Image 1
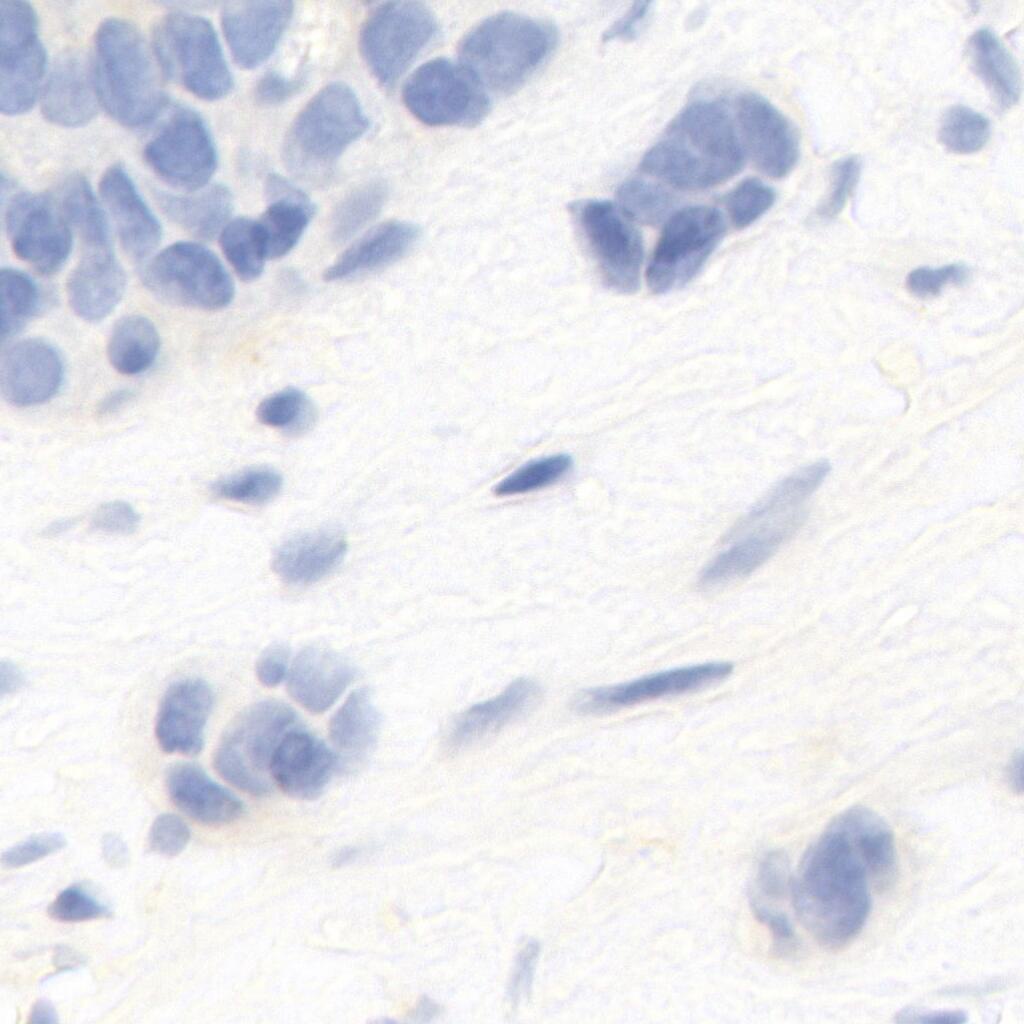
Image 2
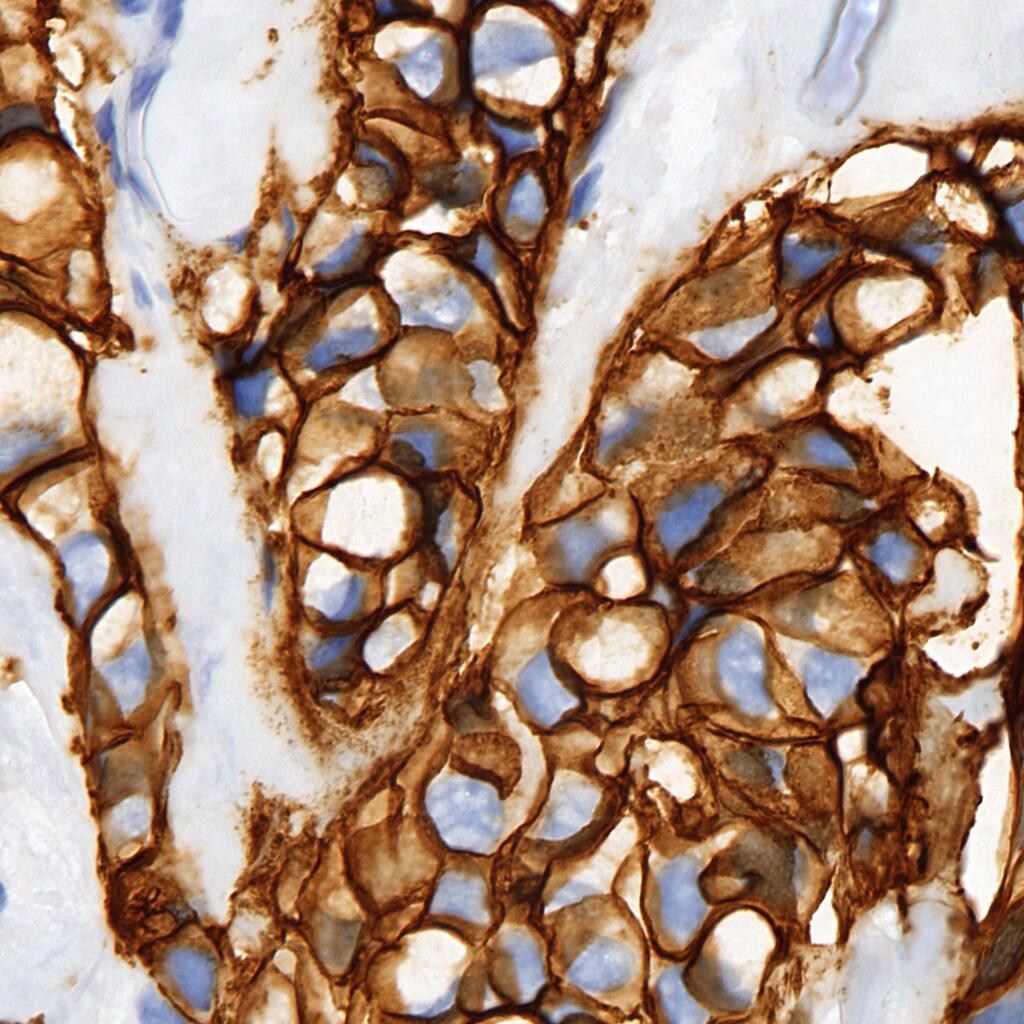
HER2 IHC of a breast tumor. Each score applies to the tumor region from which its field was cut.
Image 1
{"region_her2_ihc_score": "0", "interpretation": "negative"}
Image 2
{"region_her2_score": "3+", "interpretation": "positive"}